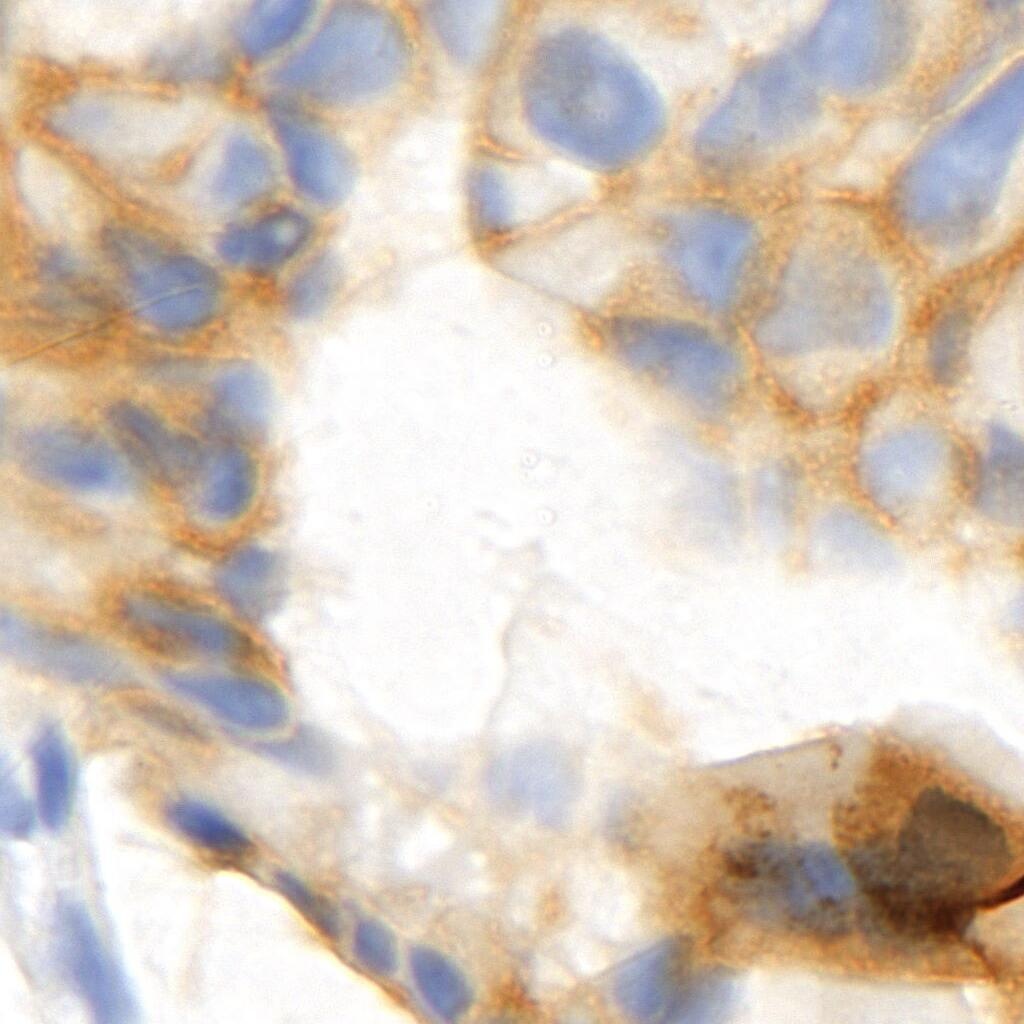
HER2 IHC of a breast tumor.
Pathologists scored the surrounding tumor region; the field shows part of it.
IHC score of the tumor region: 2+
Interpretation: equivocal. In situ hybridization is needed.